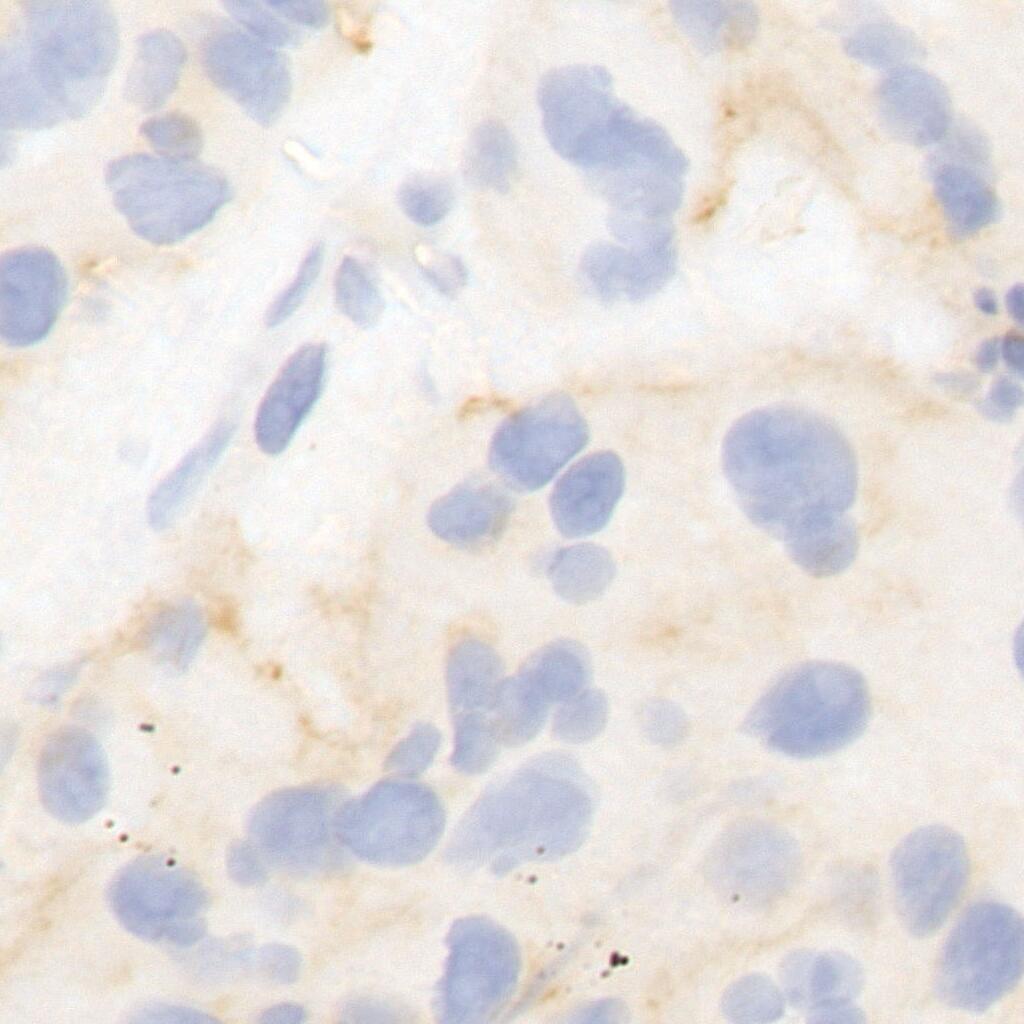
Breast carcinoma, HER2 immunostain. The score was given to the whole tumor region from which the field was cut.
HER2 score of the region: 1+
Interpretation: negative